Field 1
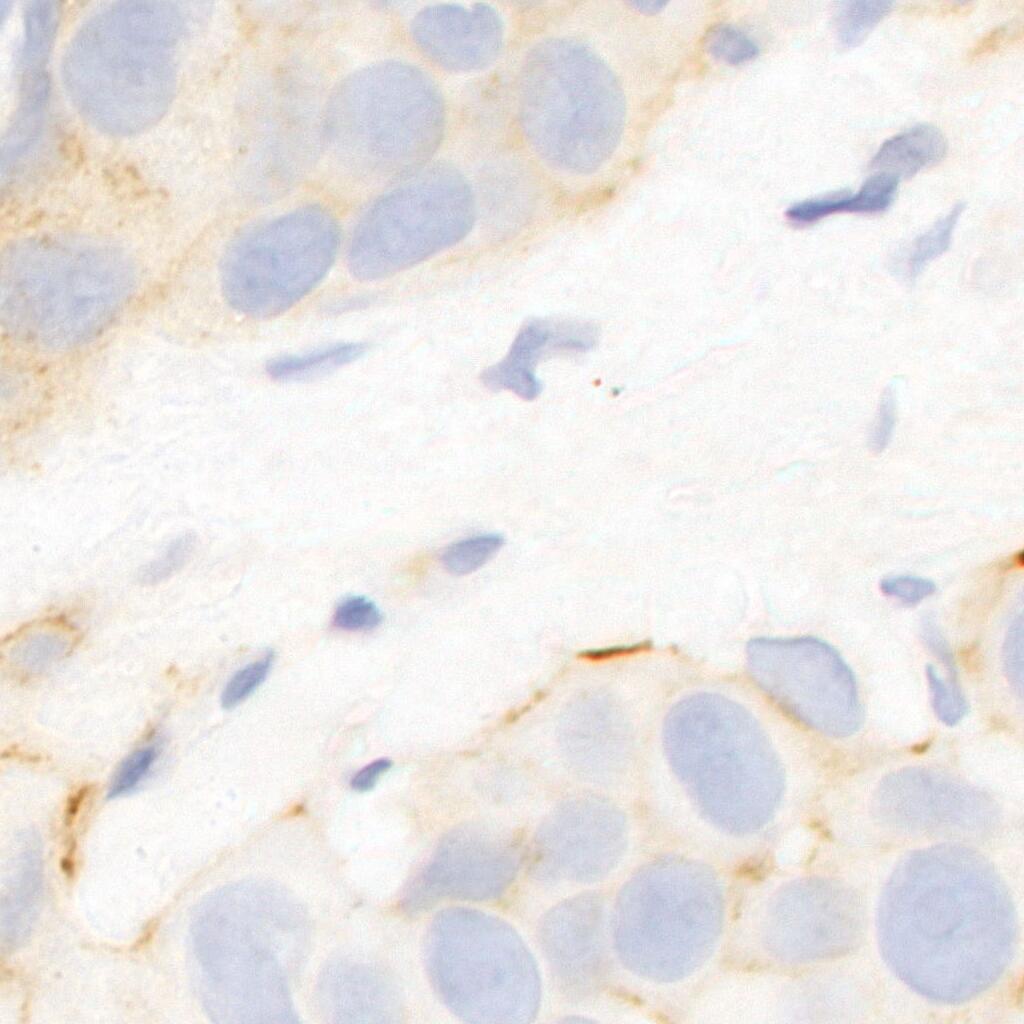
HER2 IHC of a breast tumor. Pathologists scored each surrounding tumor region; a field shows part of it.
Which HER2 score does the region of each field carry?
The region scores 1+, a score defined as faint or weak, incomplete membrane staining. The result is negative.
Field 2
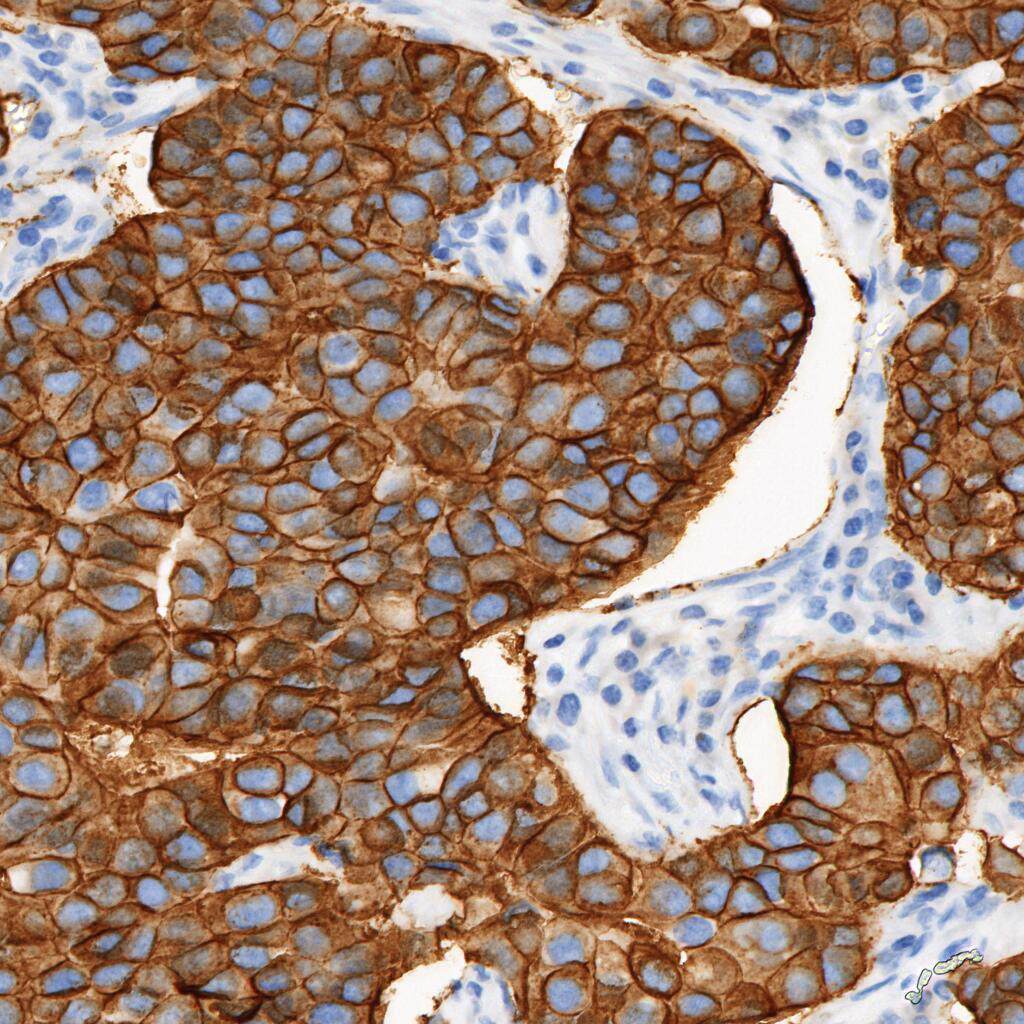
Region's HER2 IHC score: 3+ (positive).
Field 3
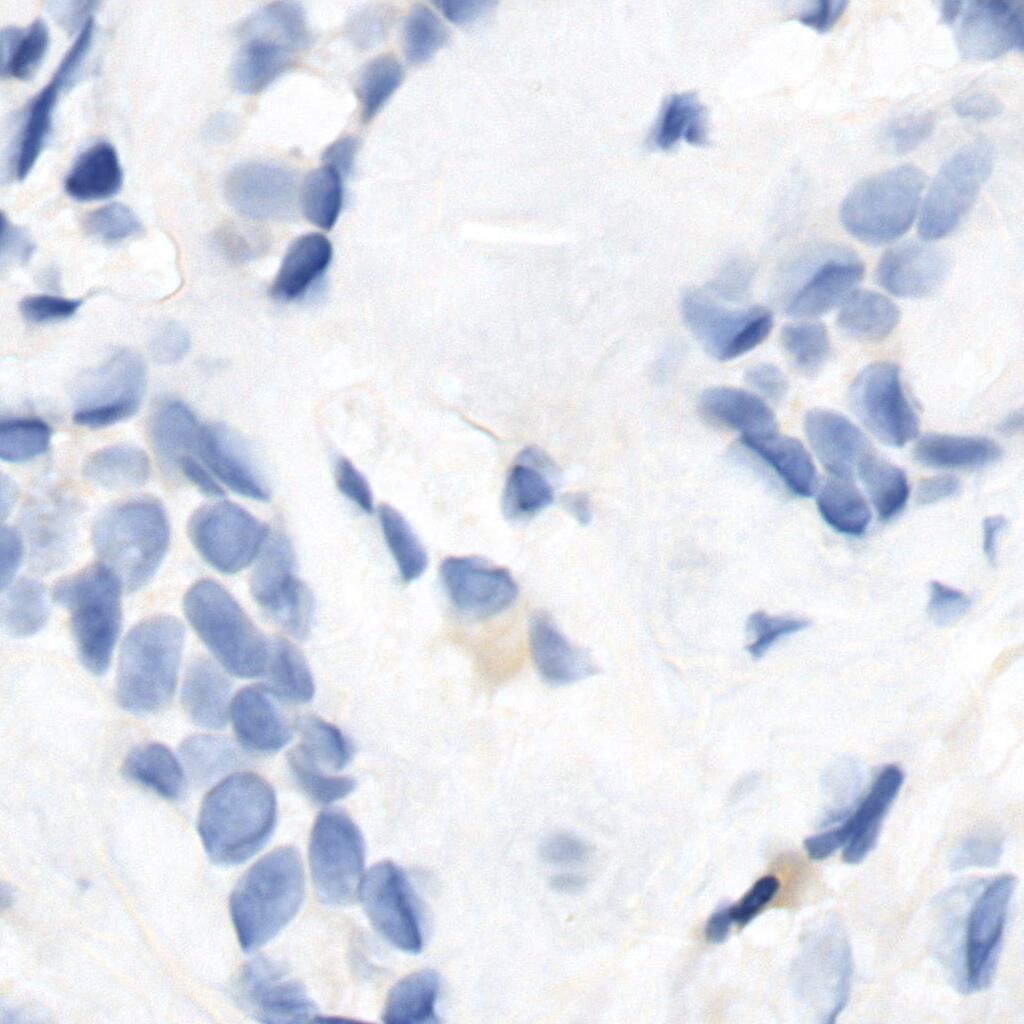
The region scores 0, which is negative.
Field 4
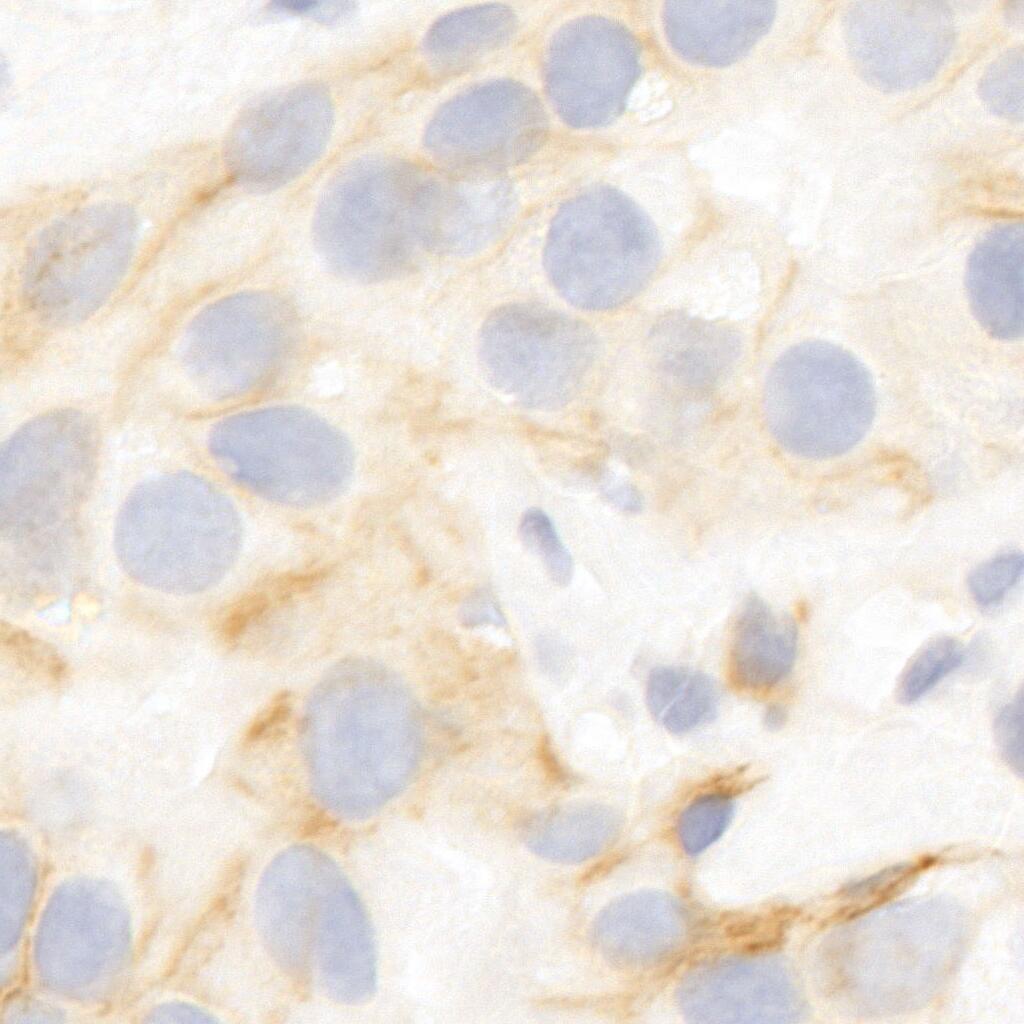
The region is negative for HER2 by immunohistochemistry (score 1+).